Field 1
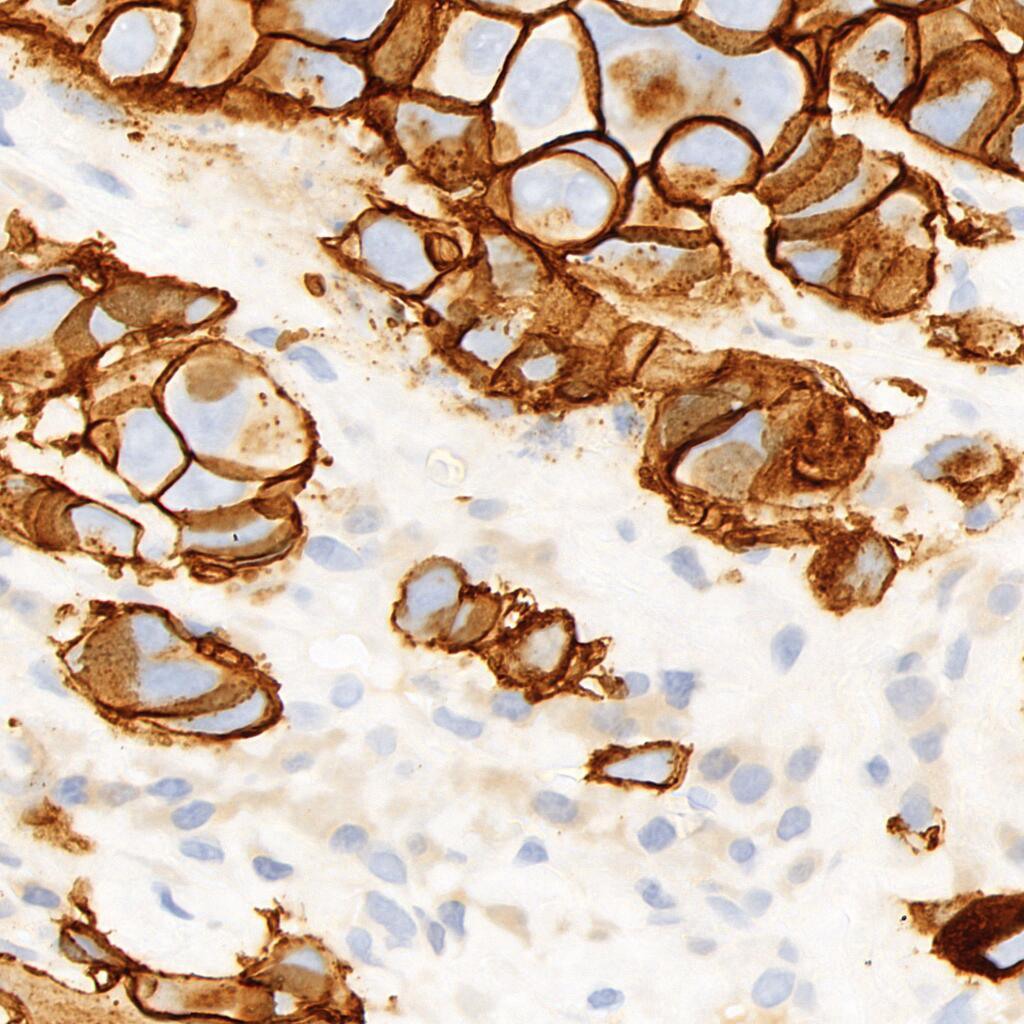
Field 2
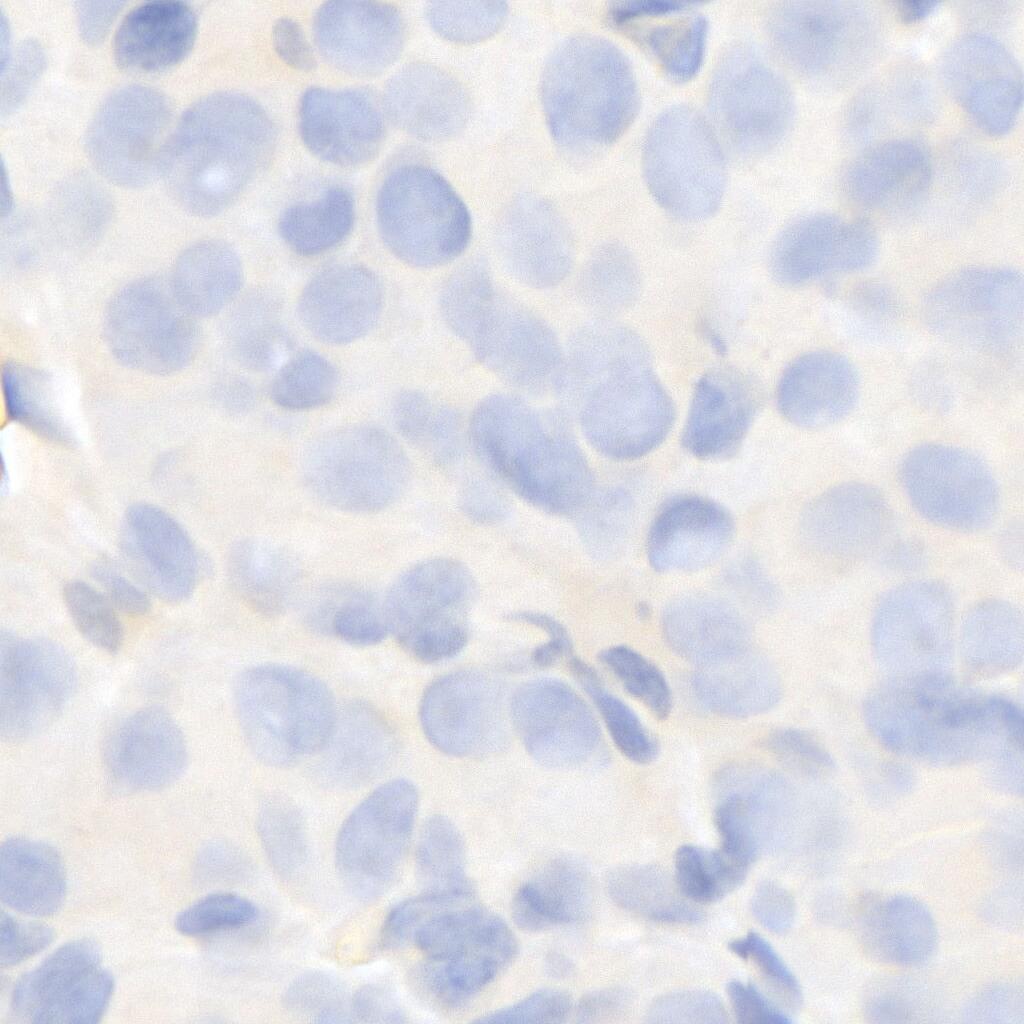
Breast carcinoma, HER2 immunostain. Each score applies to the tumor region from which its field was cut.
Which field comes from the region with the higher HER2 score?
The region of Field 1 (3+) scores higher than the region of Field 2 (0).
Field 1: positive.
Field 2: negative.